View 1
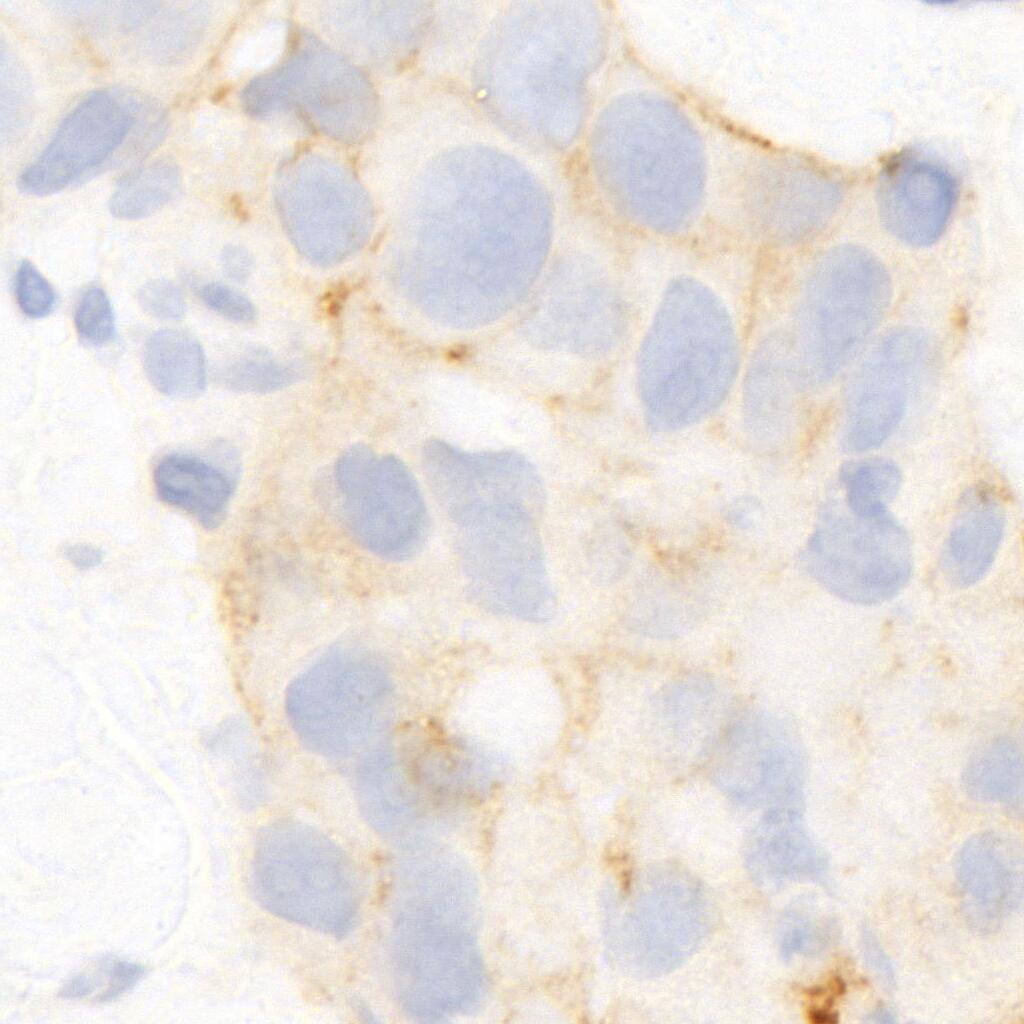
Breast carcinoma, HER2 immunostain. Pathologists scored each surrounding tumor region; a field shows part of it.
{"region_her2_score": "1+", "interpretation": "negative"}
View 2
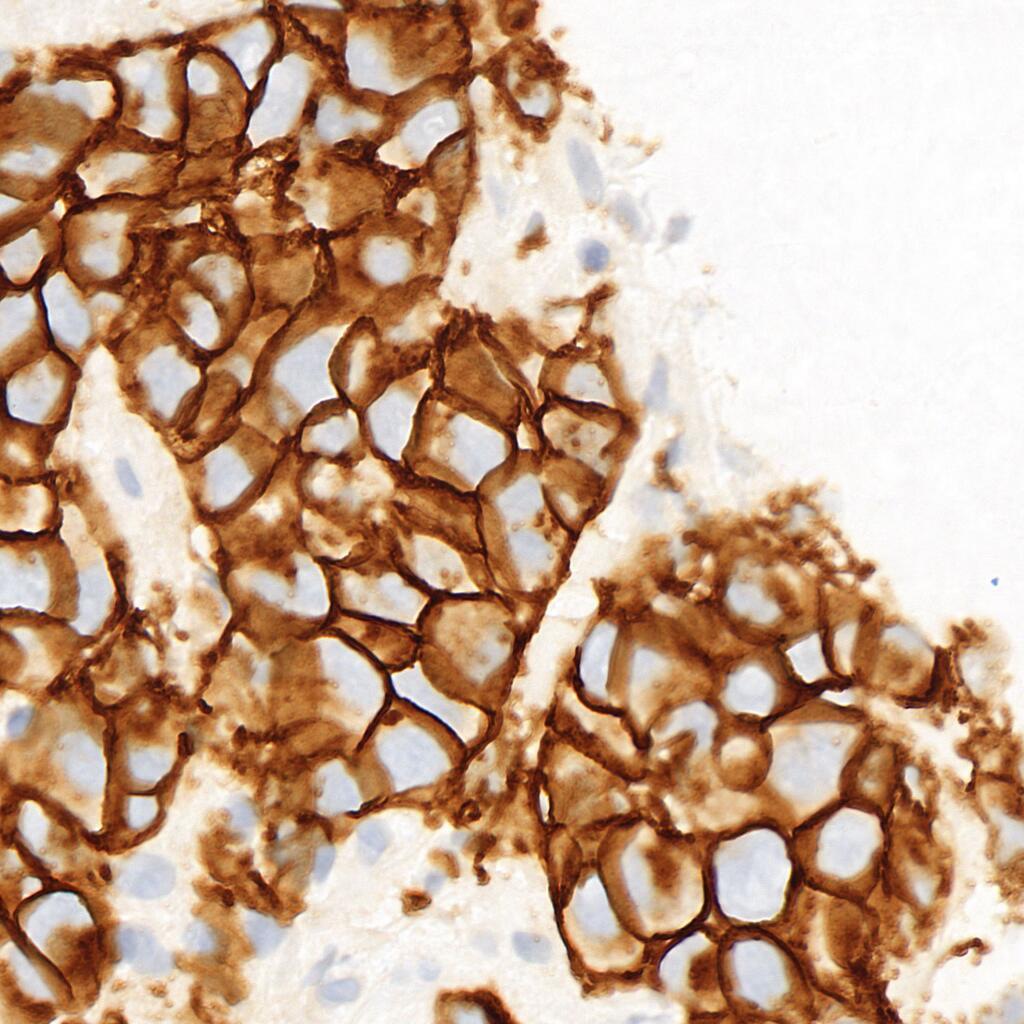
{"region_her2_score": "3+", "interpretation": "positive"}
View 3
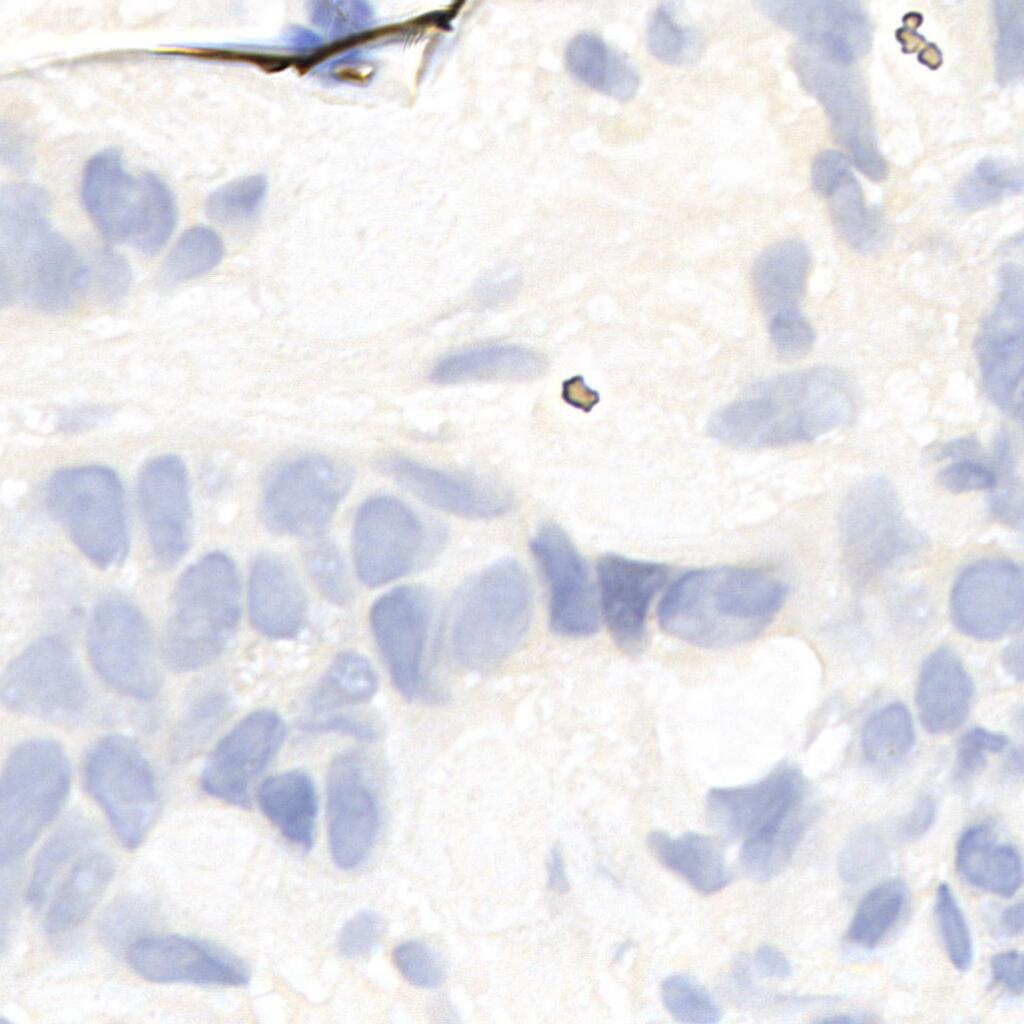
{"region_her2_score": "0", "interpretation": "negative"}